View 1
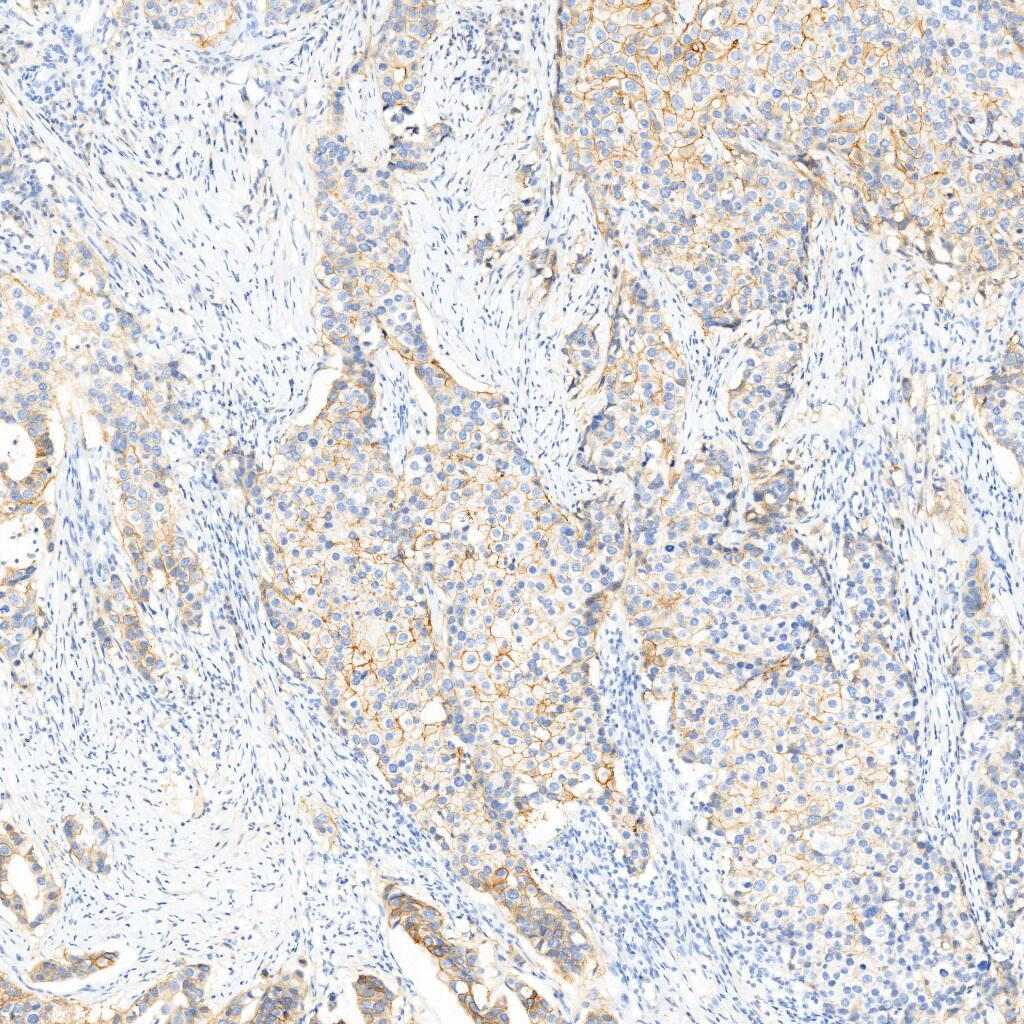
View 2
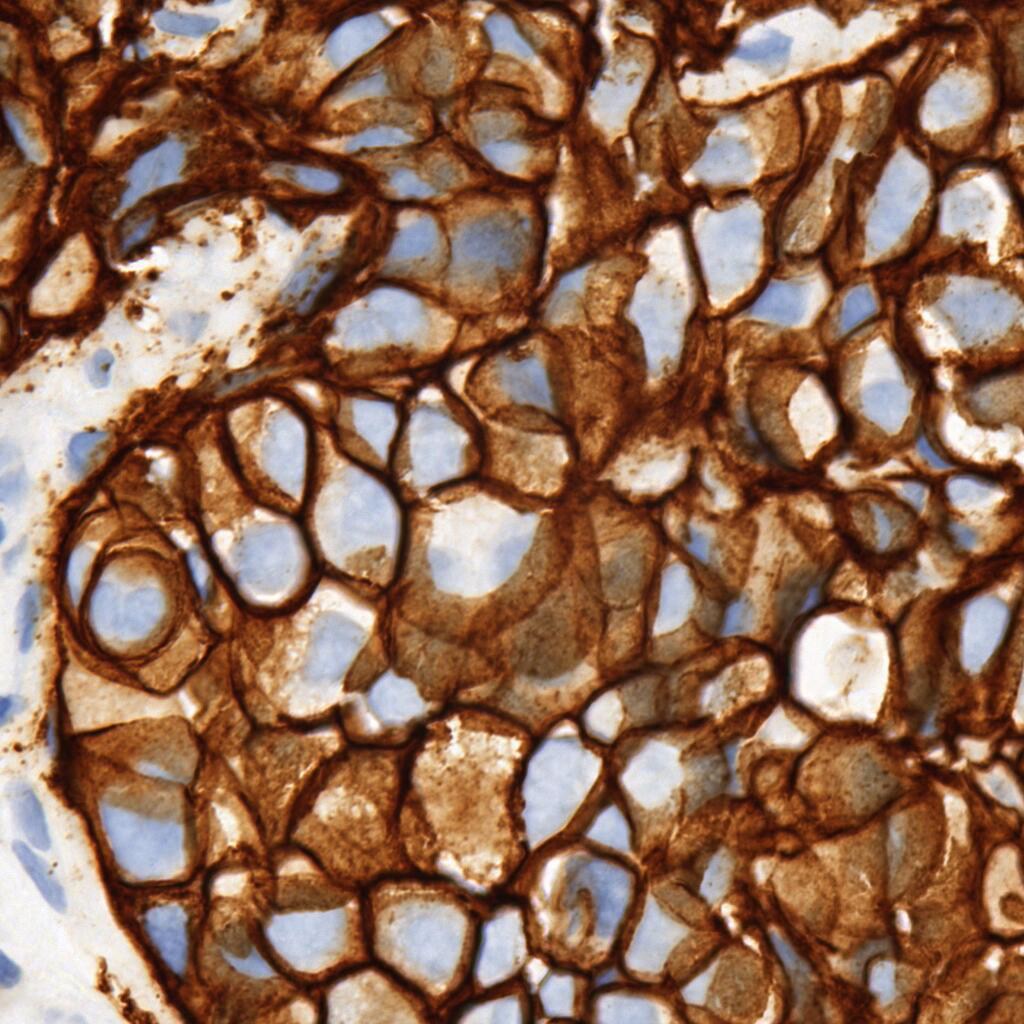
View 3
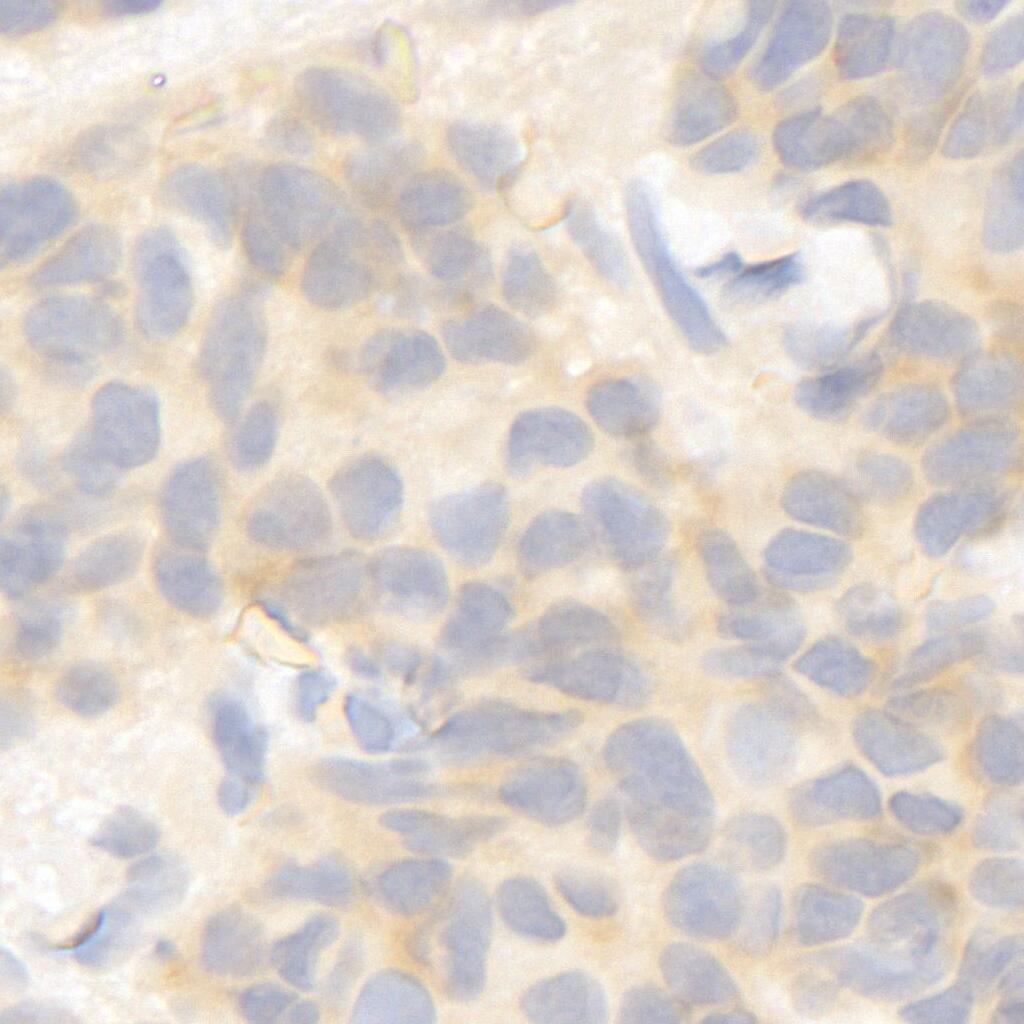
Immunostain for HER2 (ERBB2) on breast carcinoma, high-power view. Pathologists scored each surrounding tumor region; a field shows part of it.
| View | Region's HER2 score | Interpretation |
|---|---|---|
| 1 | 2+ | equivocal |
| 2 | 3+ | positive |
| 3 | 0 | negative |